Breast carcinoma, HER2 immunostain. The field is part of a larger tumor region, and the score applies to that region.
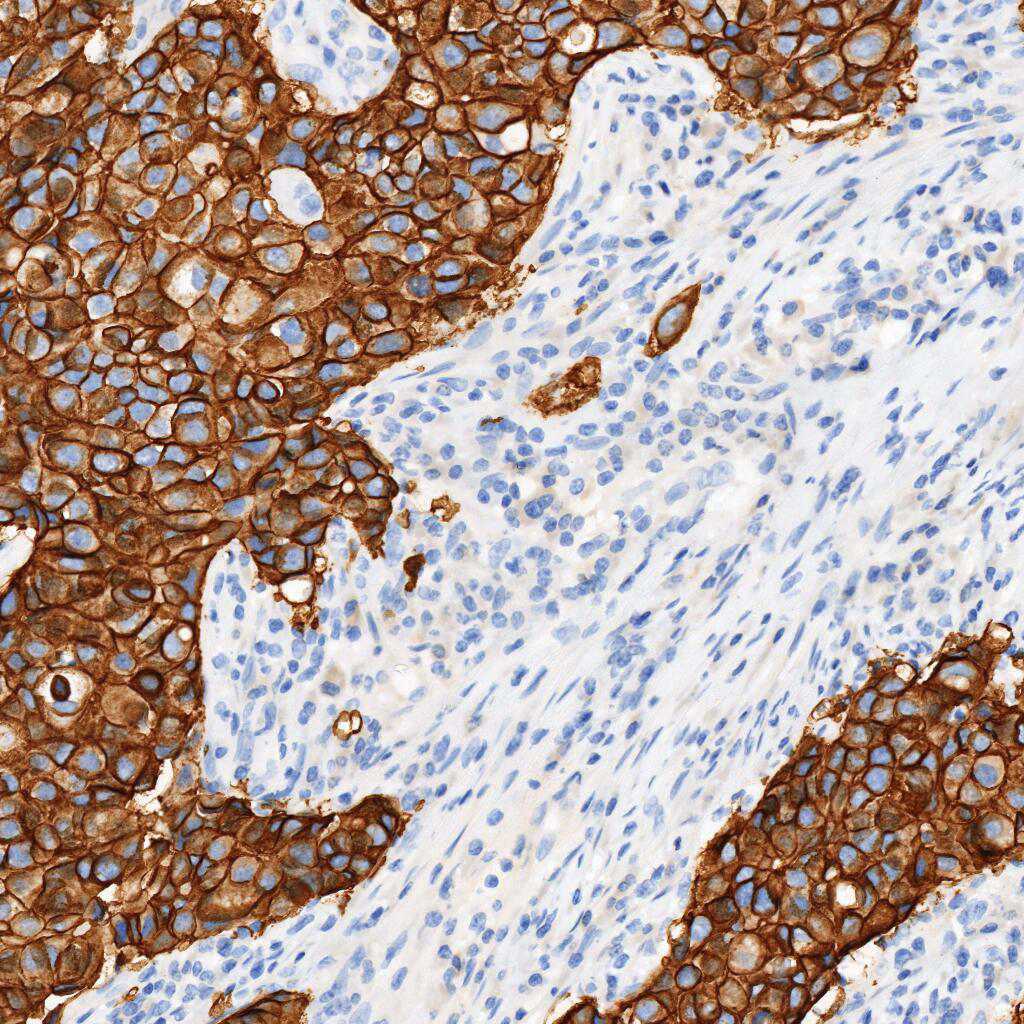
HER2 score of the region: 3+ (positive). One field does not decide a patient's score, which is read over all tumor cells in the specimen.